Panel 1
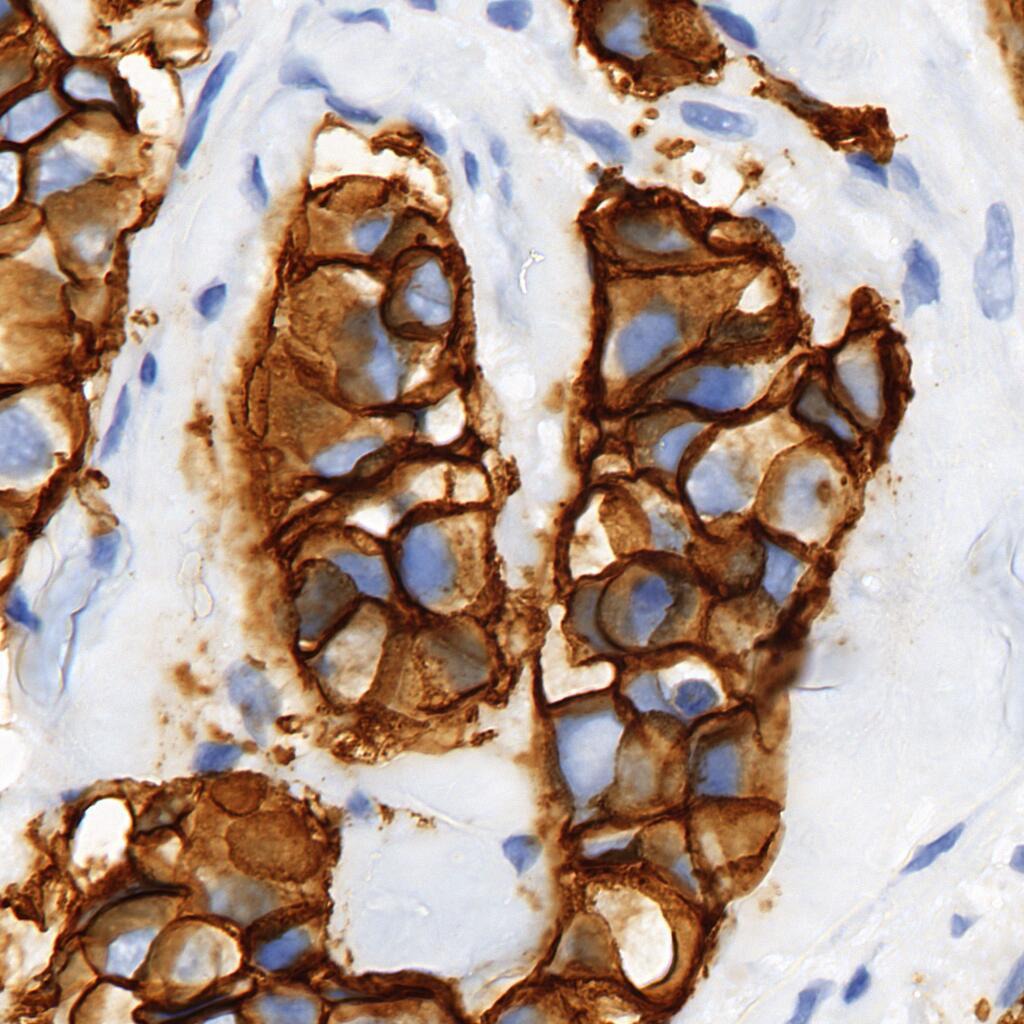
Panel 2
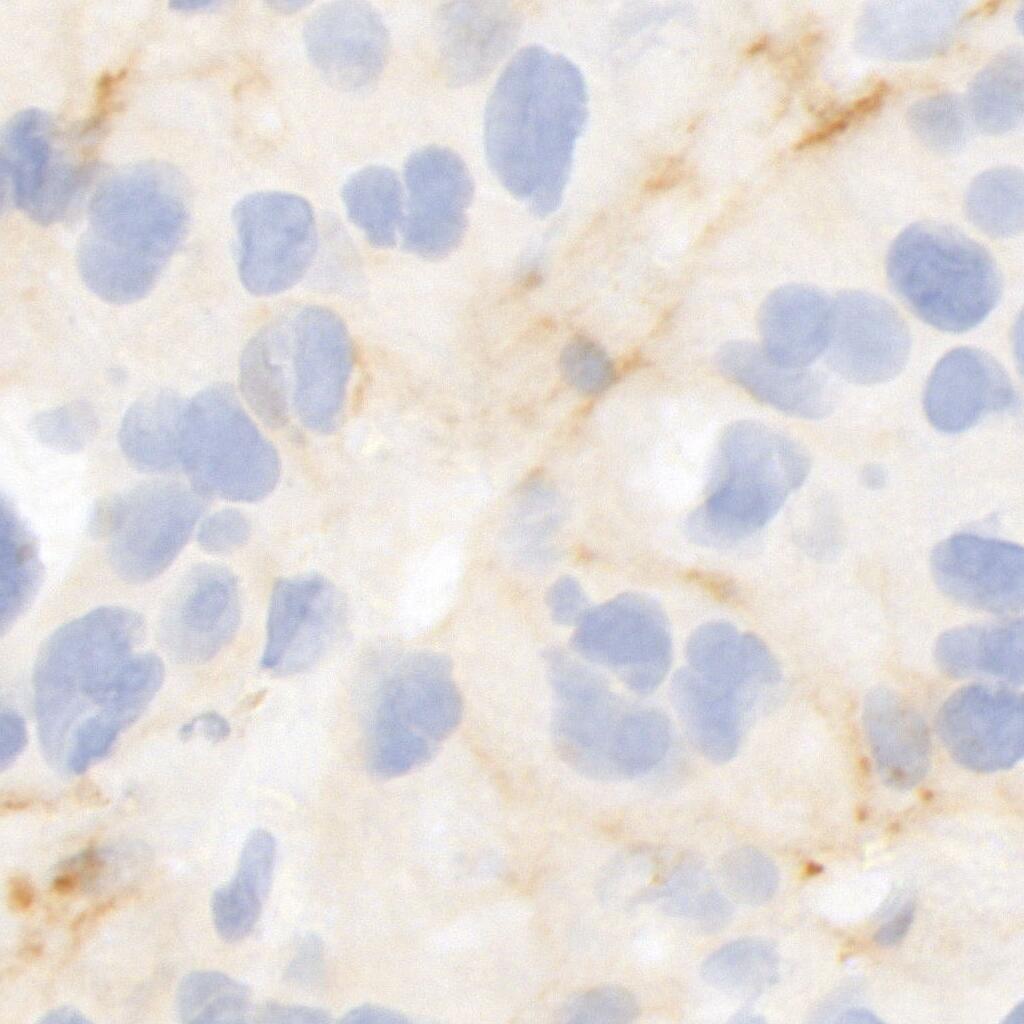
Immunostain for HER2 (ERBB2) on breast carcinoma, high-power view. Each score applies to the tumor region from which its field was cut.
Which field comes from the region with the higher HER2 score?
The region of Panel 1 (3+) scores higher than the region of Panel 2 (1+).
Panel 1: positive.
Panel 2: negative.